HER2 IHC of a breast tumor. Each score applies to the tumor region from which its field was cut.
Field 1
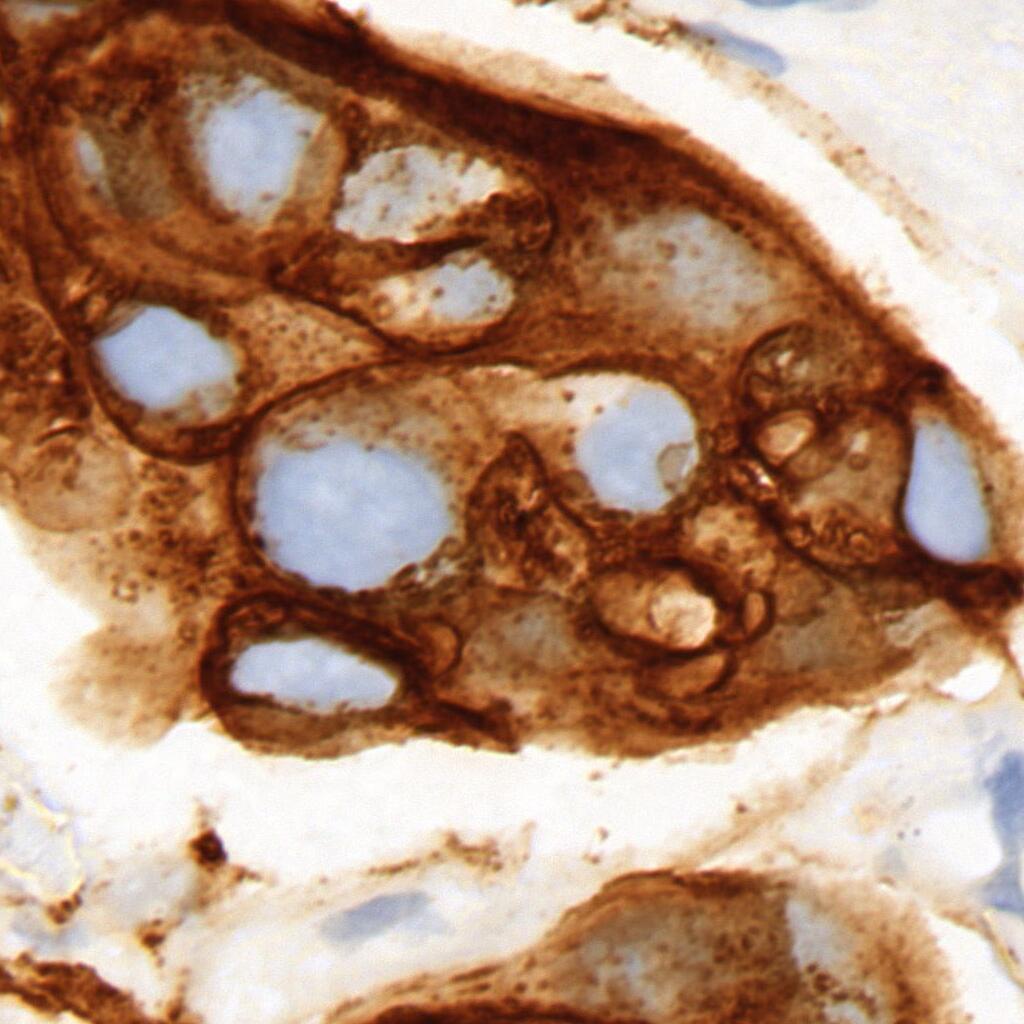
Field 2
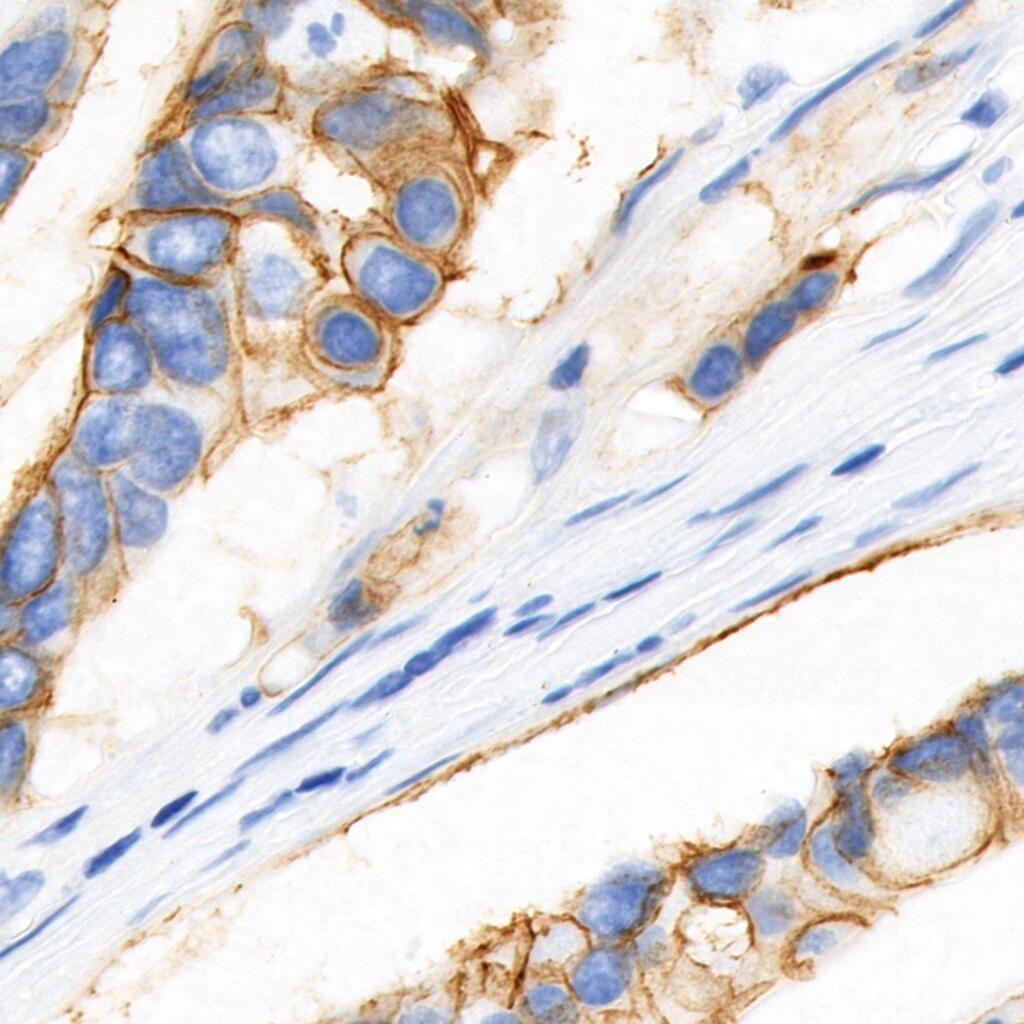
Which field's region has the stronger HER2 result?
The region of Field 1 (3+) scores higher than the region of Field 2 (2+).
Field 1: positive.
Field 2: equivocal.